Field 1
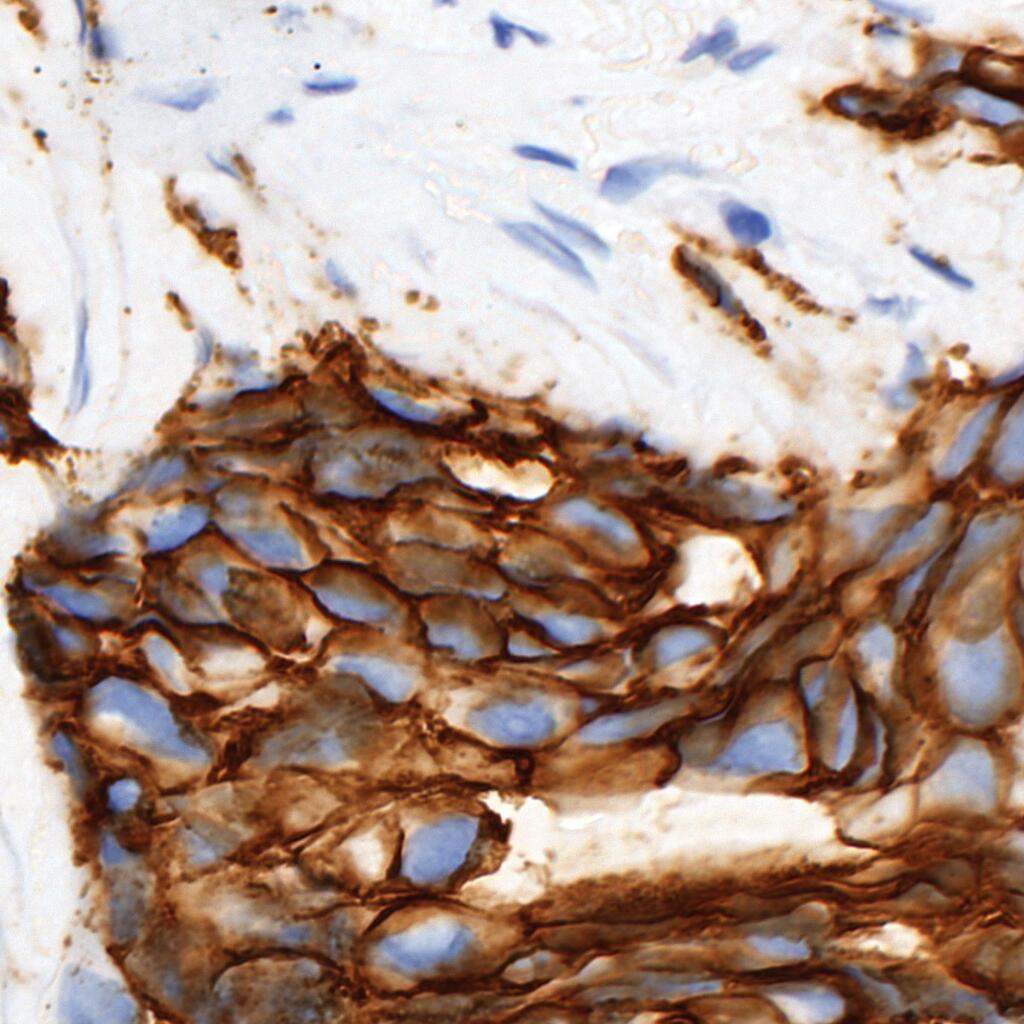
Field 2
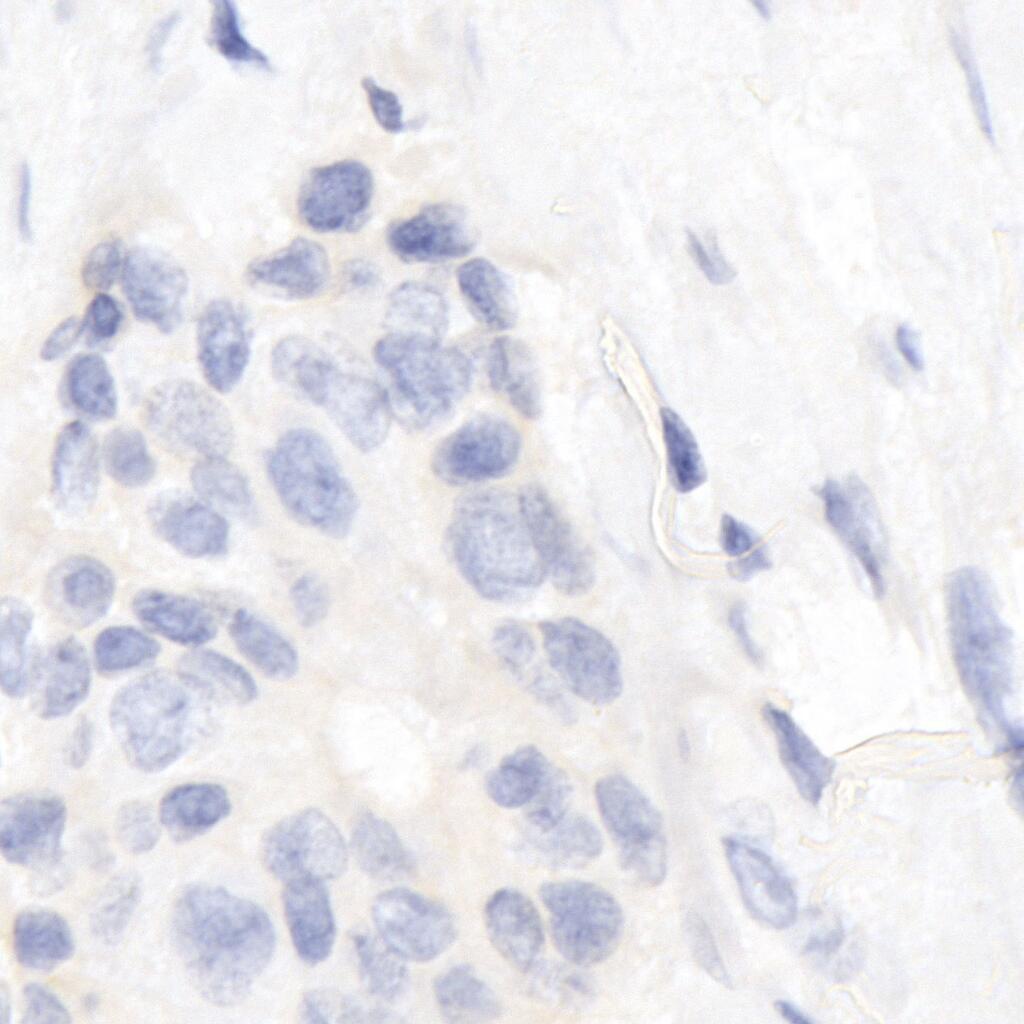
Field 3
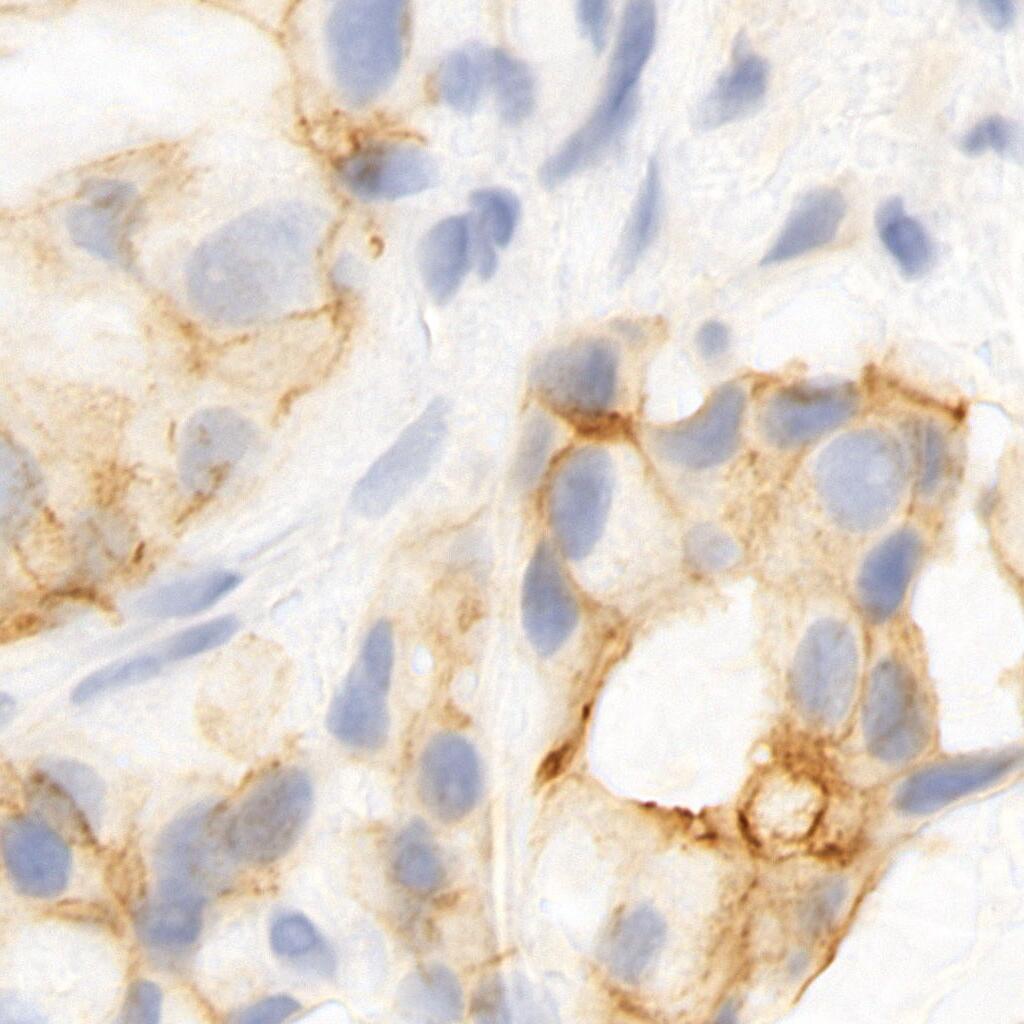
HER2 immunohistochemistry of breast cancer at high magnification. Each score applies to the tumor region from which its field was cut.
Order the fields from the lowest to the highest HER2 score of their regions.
Field 2 (0), Field 3 (1+), Field 1 (3+).
Field 1: positive.
Field 2: negative.
Field 3: negative.